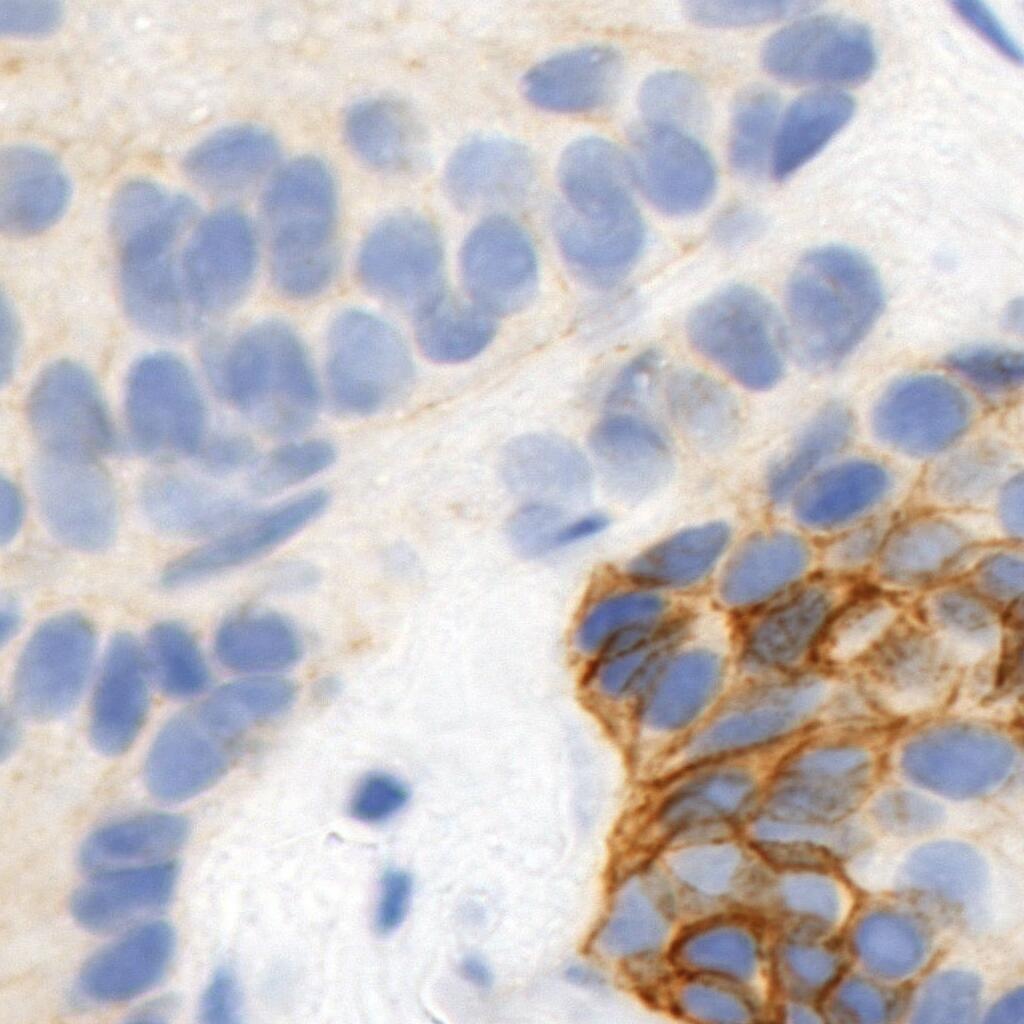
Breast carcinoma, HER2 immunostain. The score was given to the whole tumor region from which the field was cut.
IHC score of the tumor region: 2+
Interpretation: equivocal. In situ hybridization is needed.